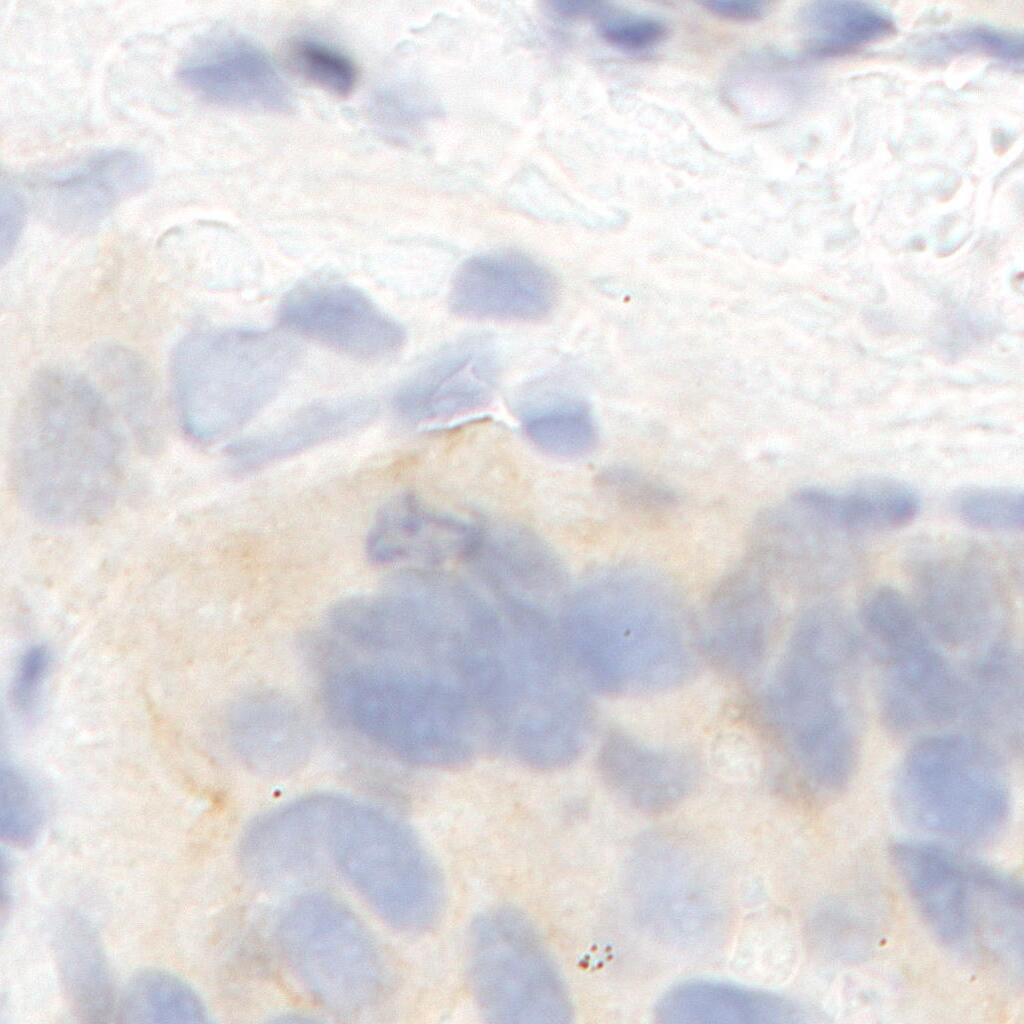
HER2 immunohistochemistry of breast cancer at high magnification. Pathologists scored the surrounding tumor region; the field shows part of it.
HER2 score of the region: 0, negative.